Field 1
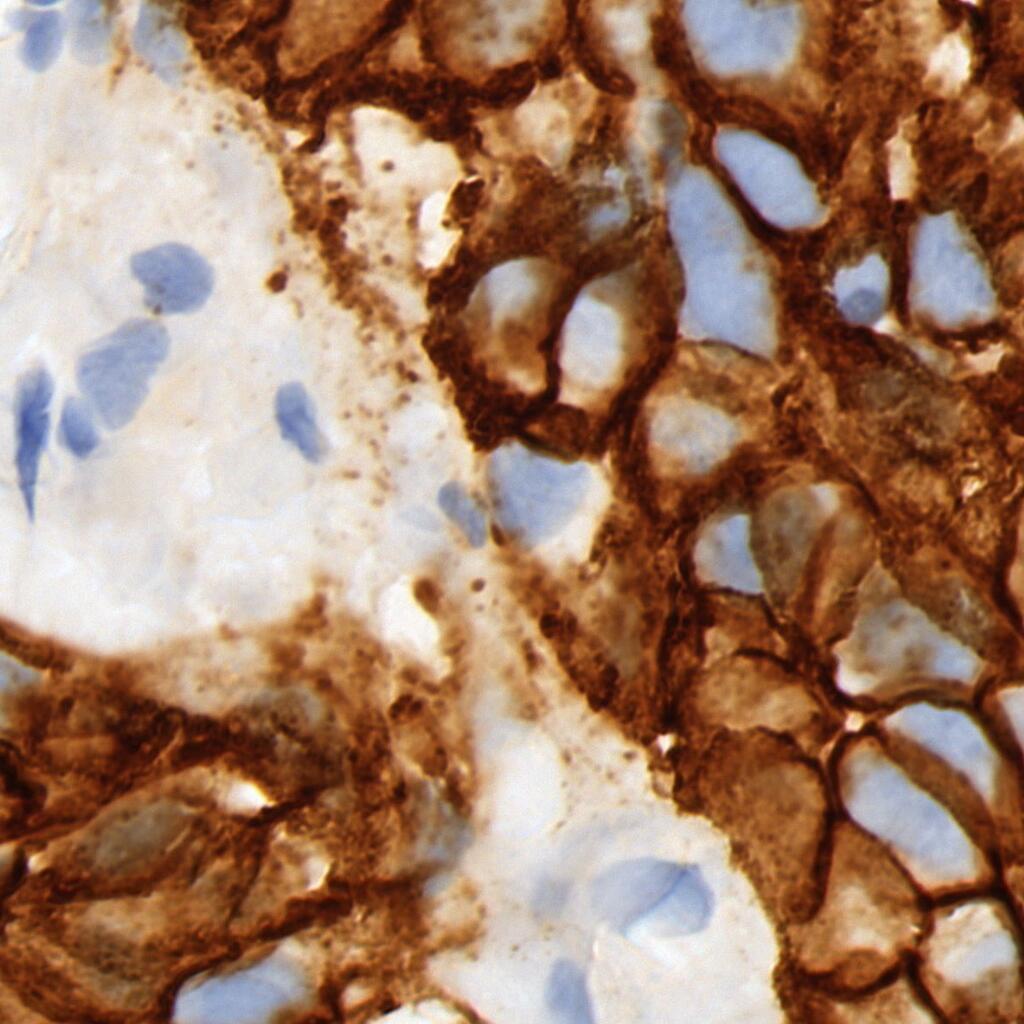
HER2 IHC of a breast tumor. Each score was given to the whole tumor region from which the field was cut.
HER2 score of the region: 3+, positive. This score means strong, complete circumferential membrane staining in more than 10% of tumor cells.
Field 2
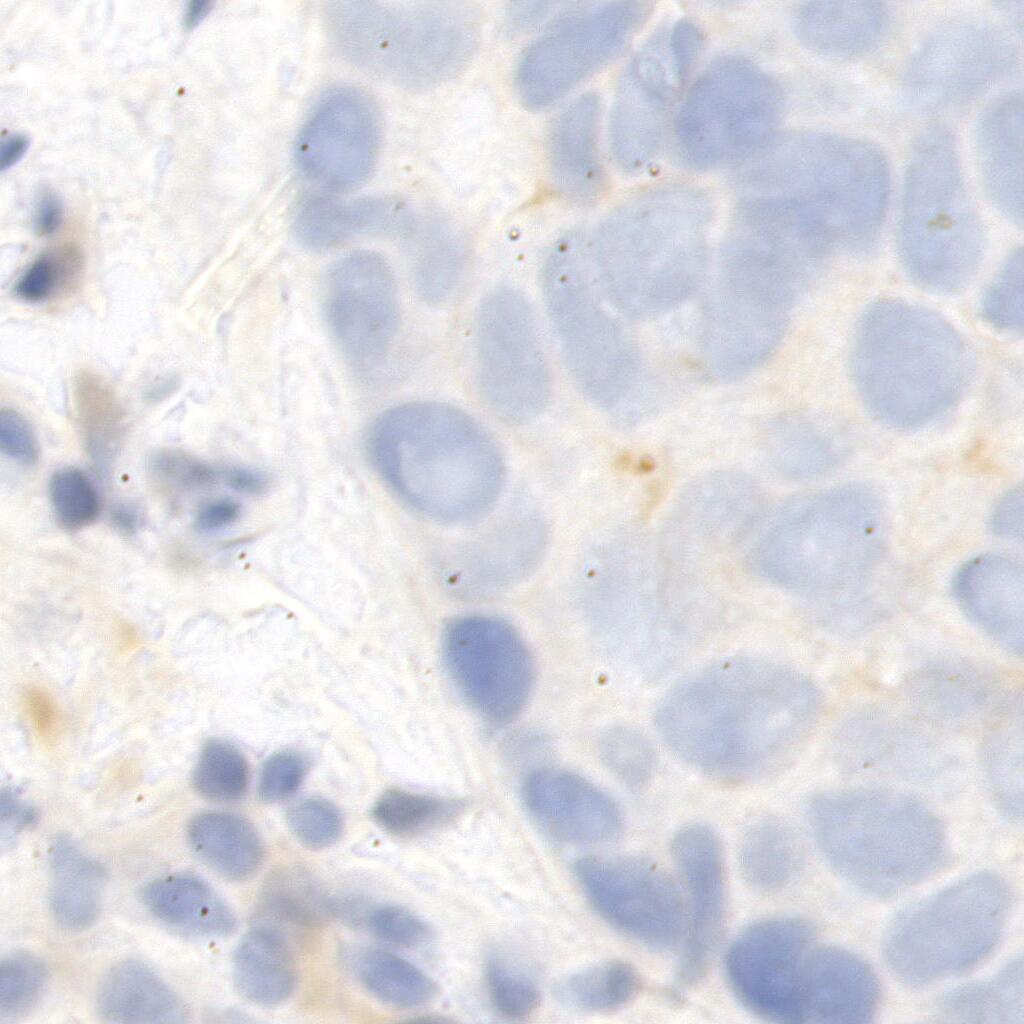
HER2 score of the region: 0, negative.
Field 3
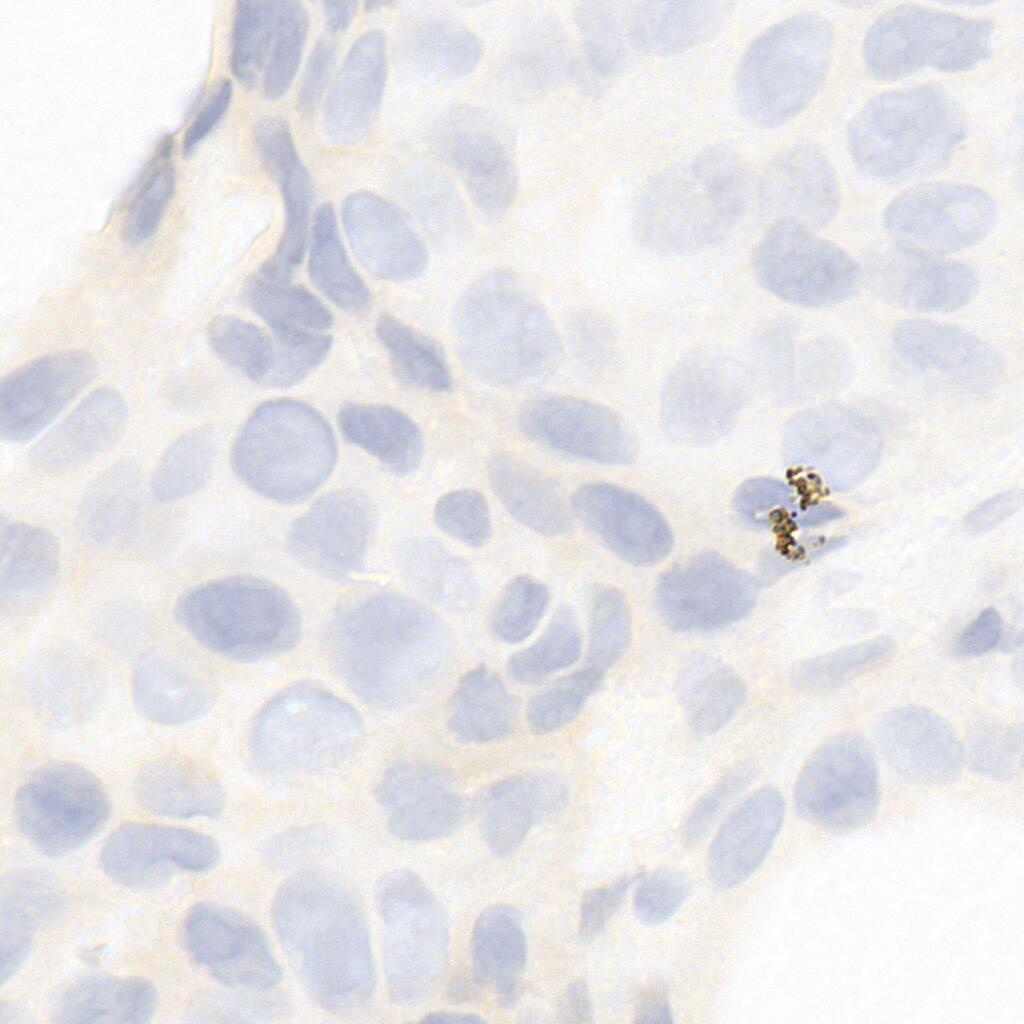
The region scores 0, which is negative.